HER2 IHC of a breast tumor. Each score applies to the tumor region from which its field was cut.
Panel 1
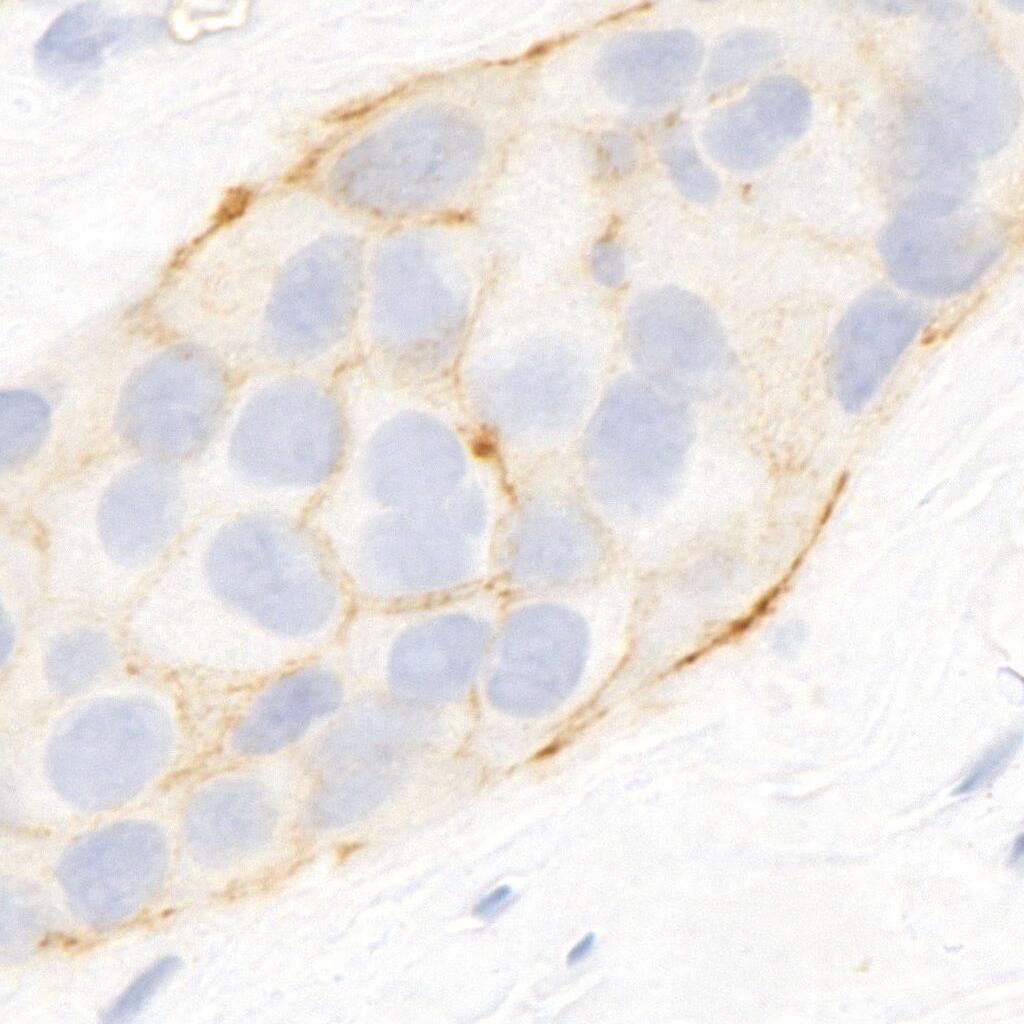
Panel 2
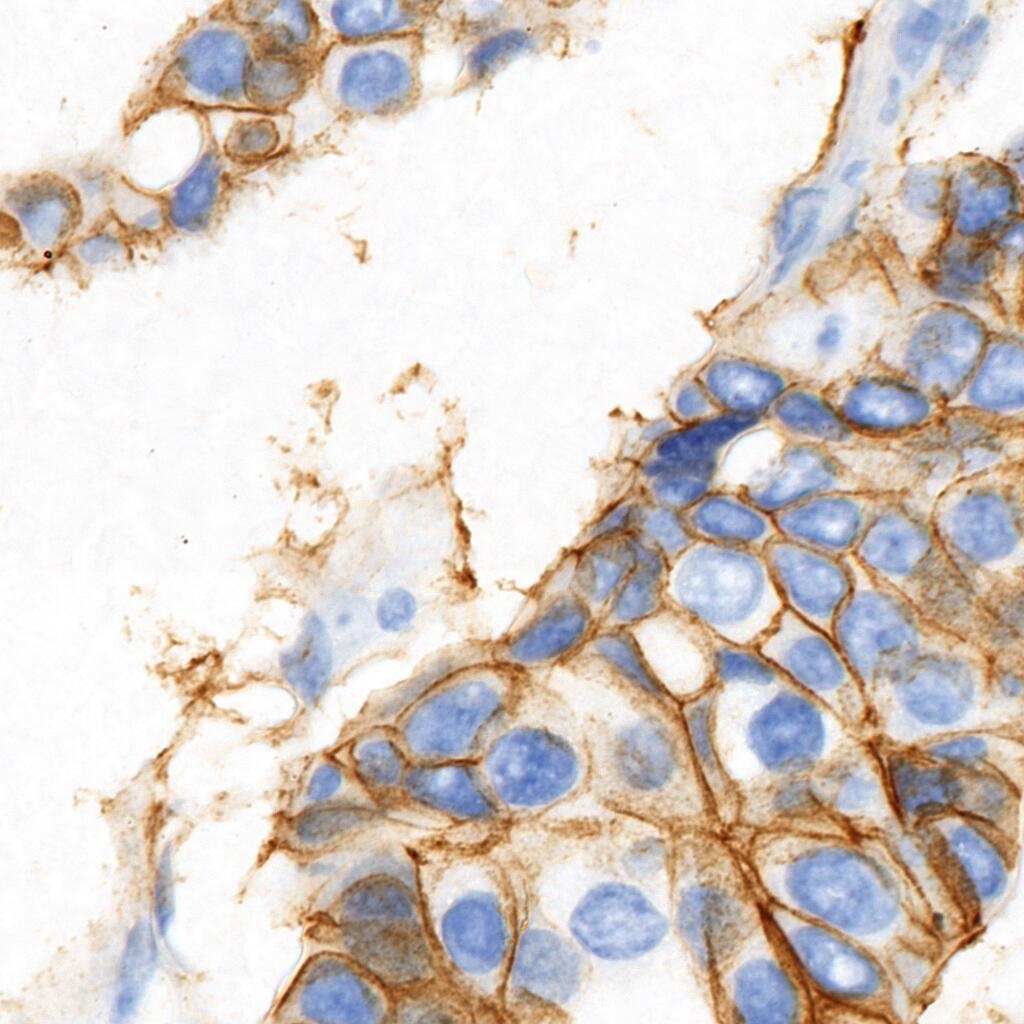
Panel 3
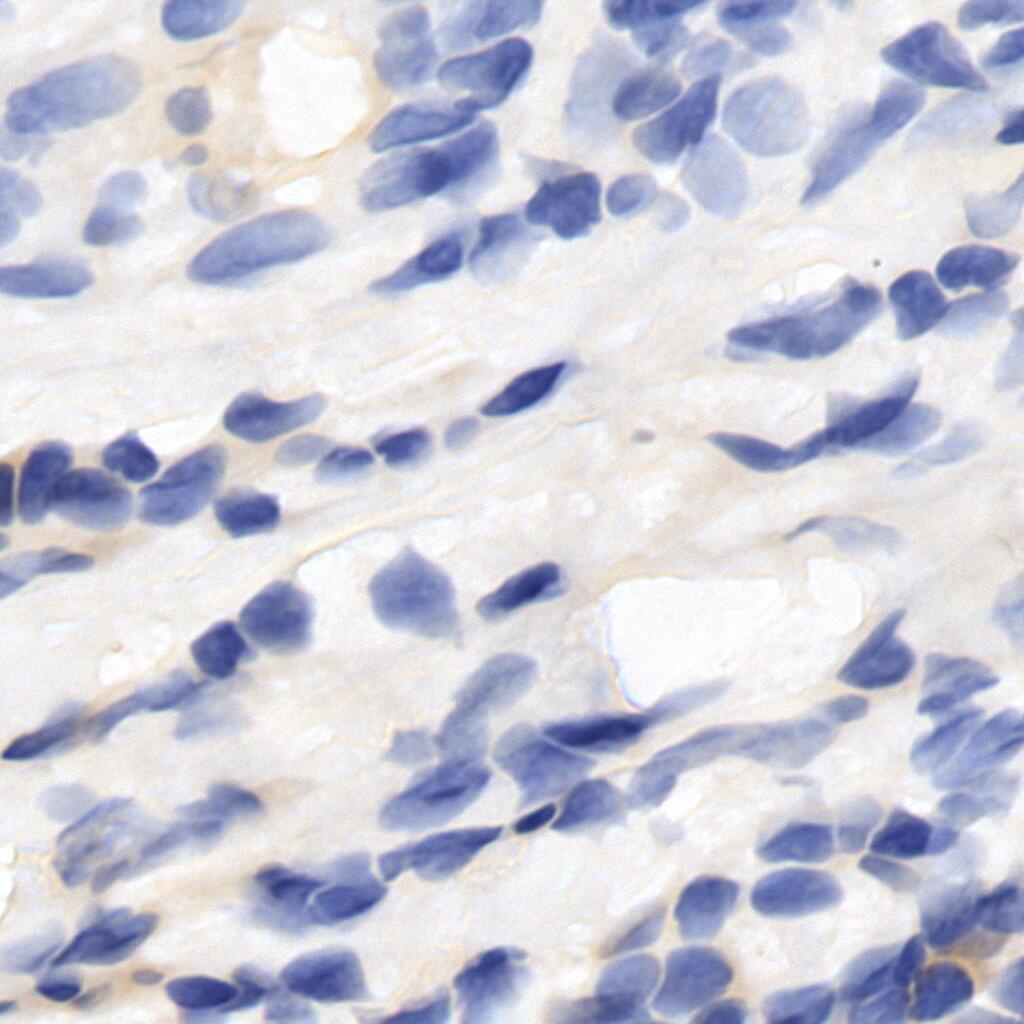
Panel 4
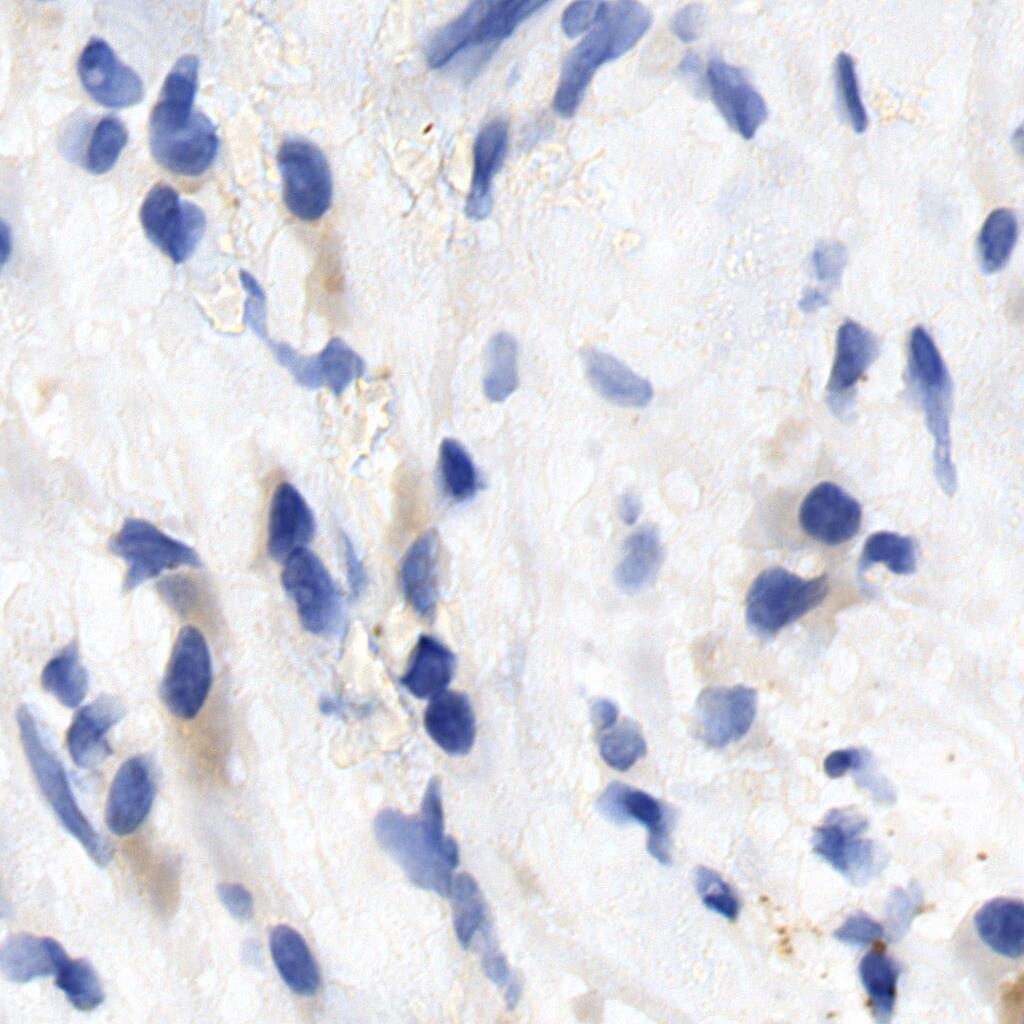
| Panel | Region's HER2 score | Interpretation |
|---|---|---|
| 1 | 1+ | negative |
| 2 | 2+ | equivocal |
| 3 | 0 | negative |
| 4 | 0 | negative |